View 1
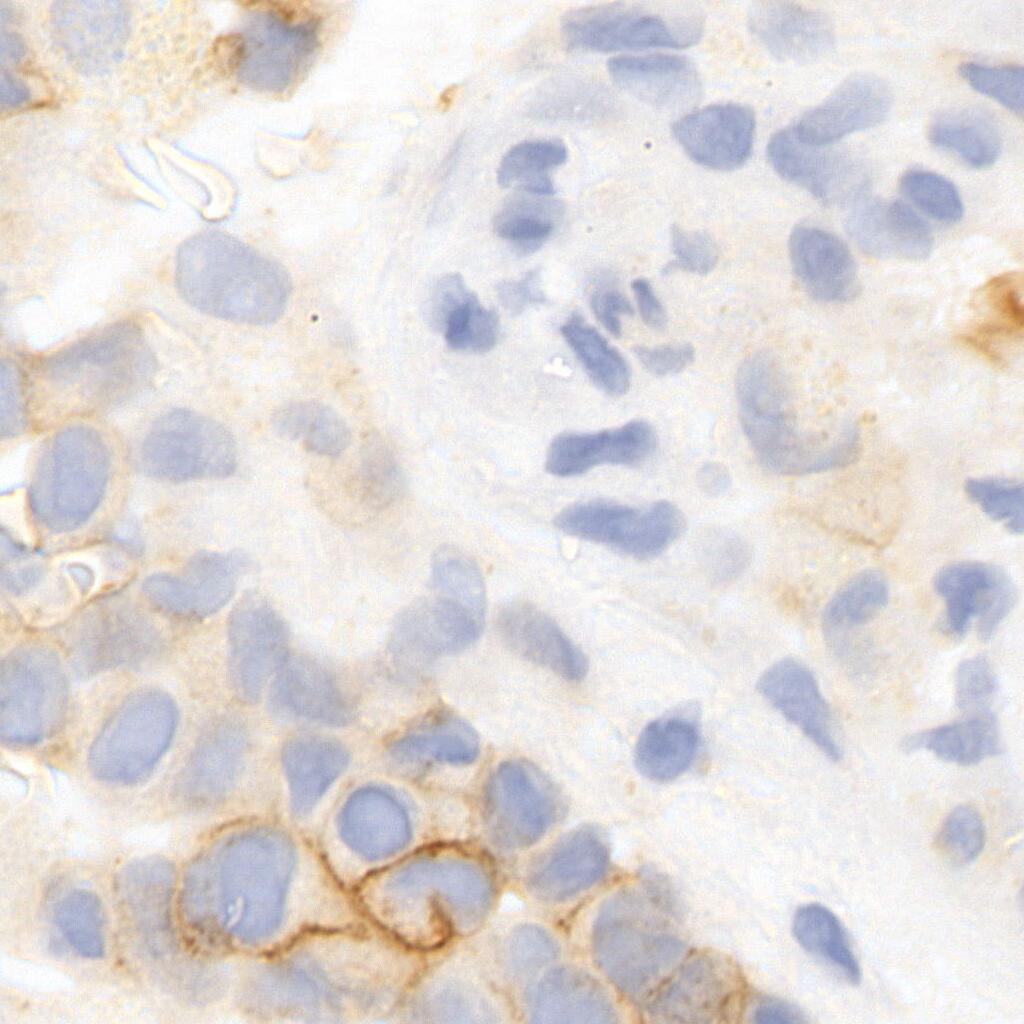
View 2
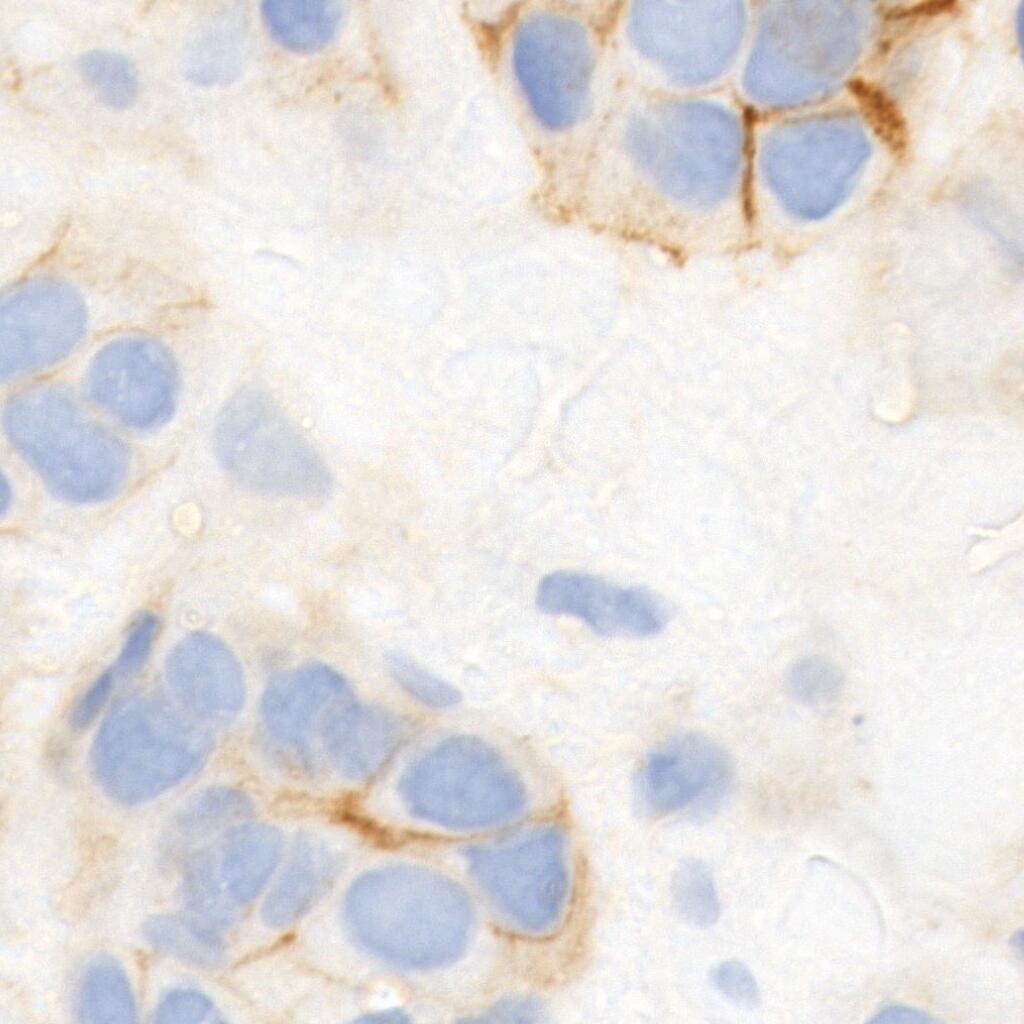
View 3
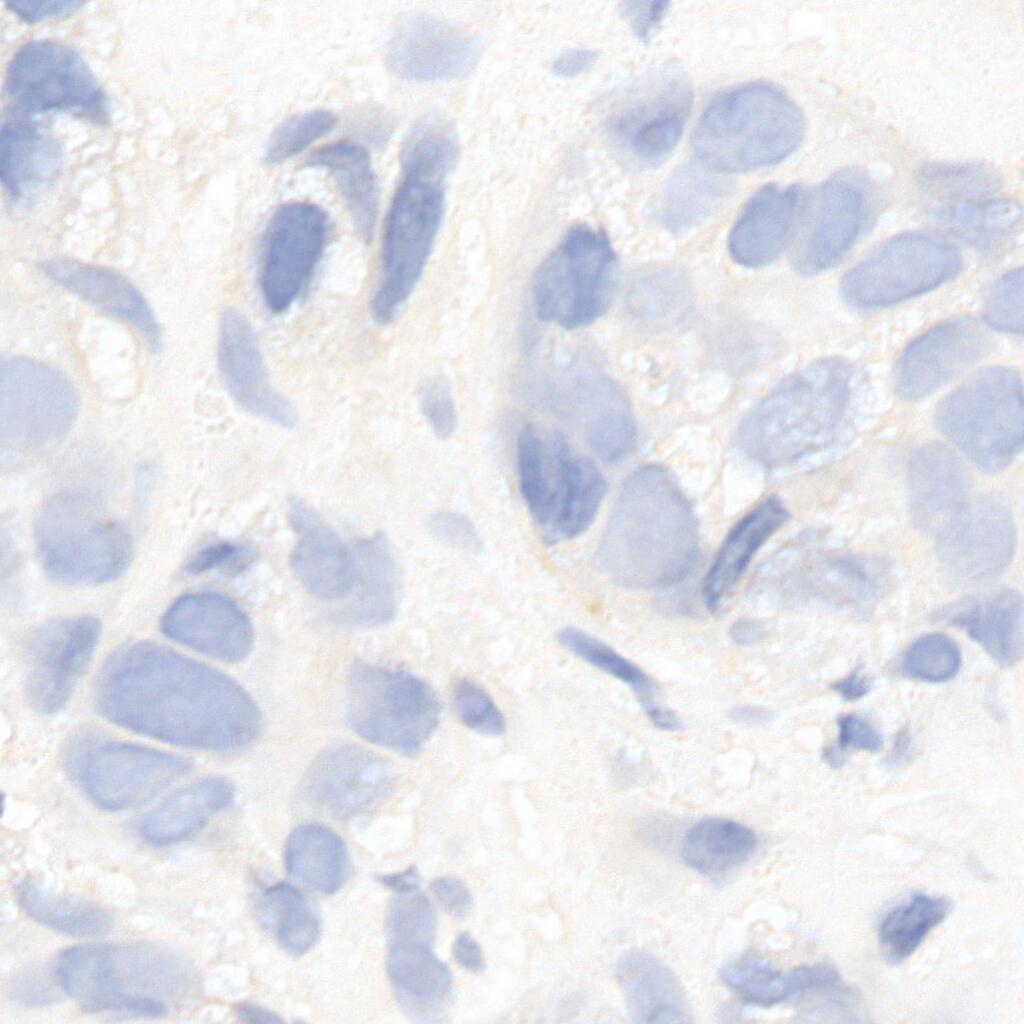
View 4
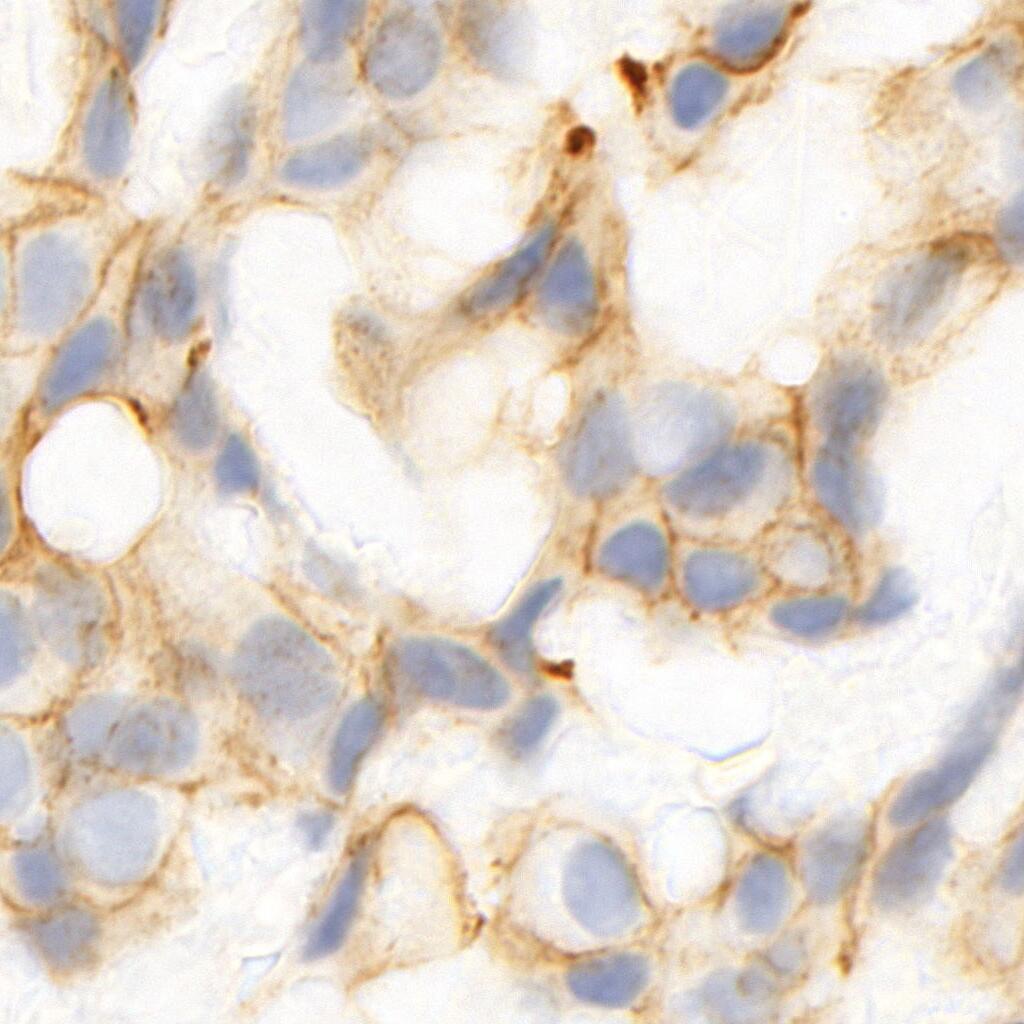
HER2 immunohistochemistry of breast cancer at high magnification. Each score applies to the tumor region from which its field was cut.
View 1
The region scores 1+, a score defined as faint or weak, incomplete membrane staining. The result is negative.
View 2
HER2 score of the region: 1+, negative.
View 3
The region is negative for HER2 by immunohistochemistry (score 0).
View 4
The region is negative for HER2 by immunohistochemistry (score 1+).